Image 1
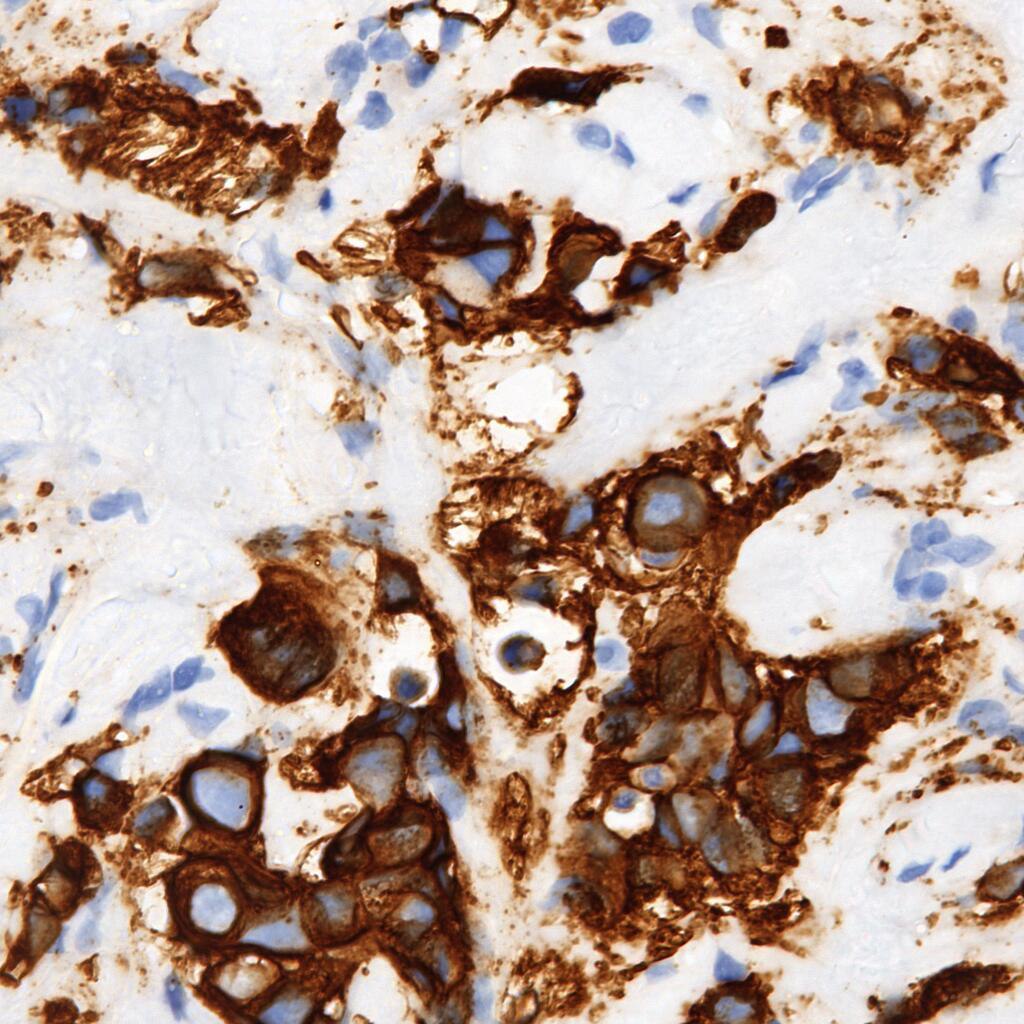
HER2 immunohistochemistry of breast cancer at high magnification.
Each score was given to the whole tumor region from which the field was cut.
Region's HER2 IHC score: 3+
Interpretation: positive
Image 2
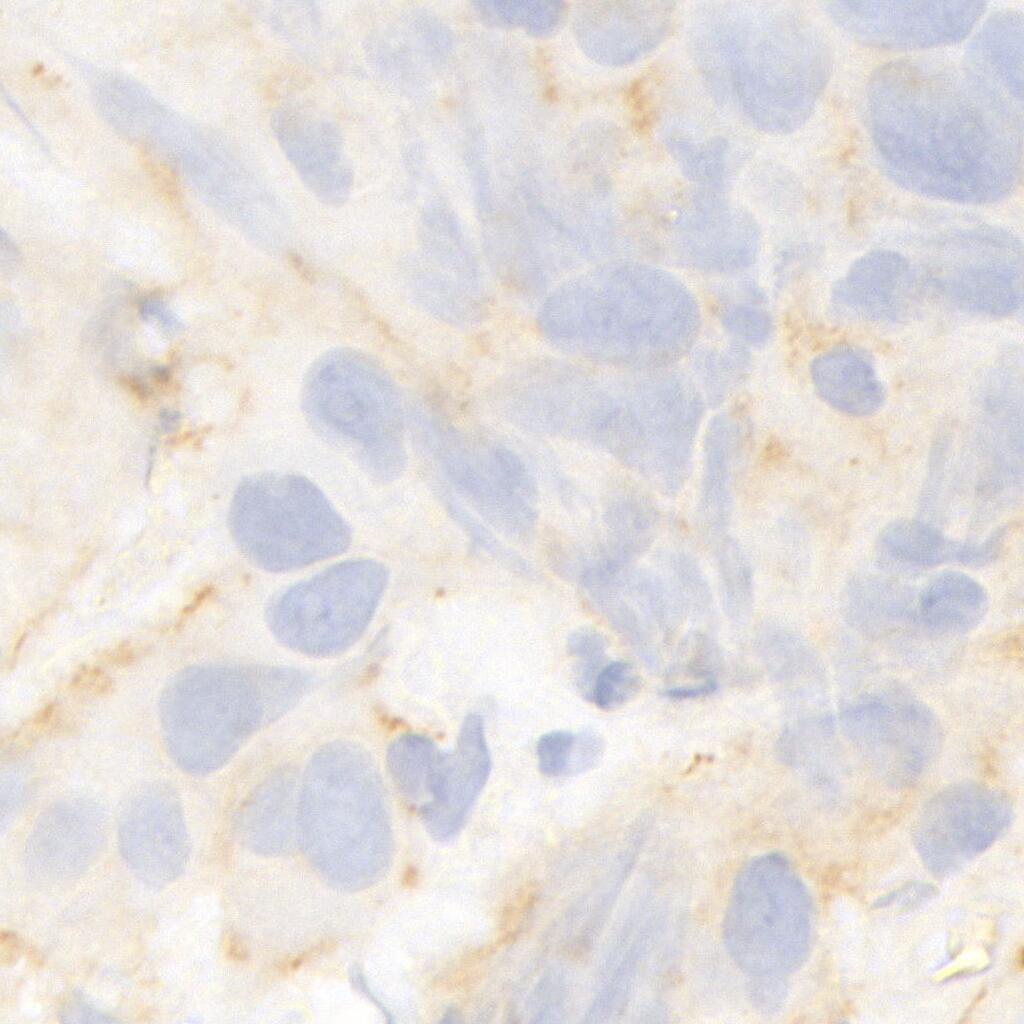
IHC score of the tumor region: 1+
Interpretation: negative